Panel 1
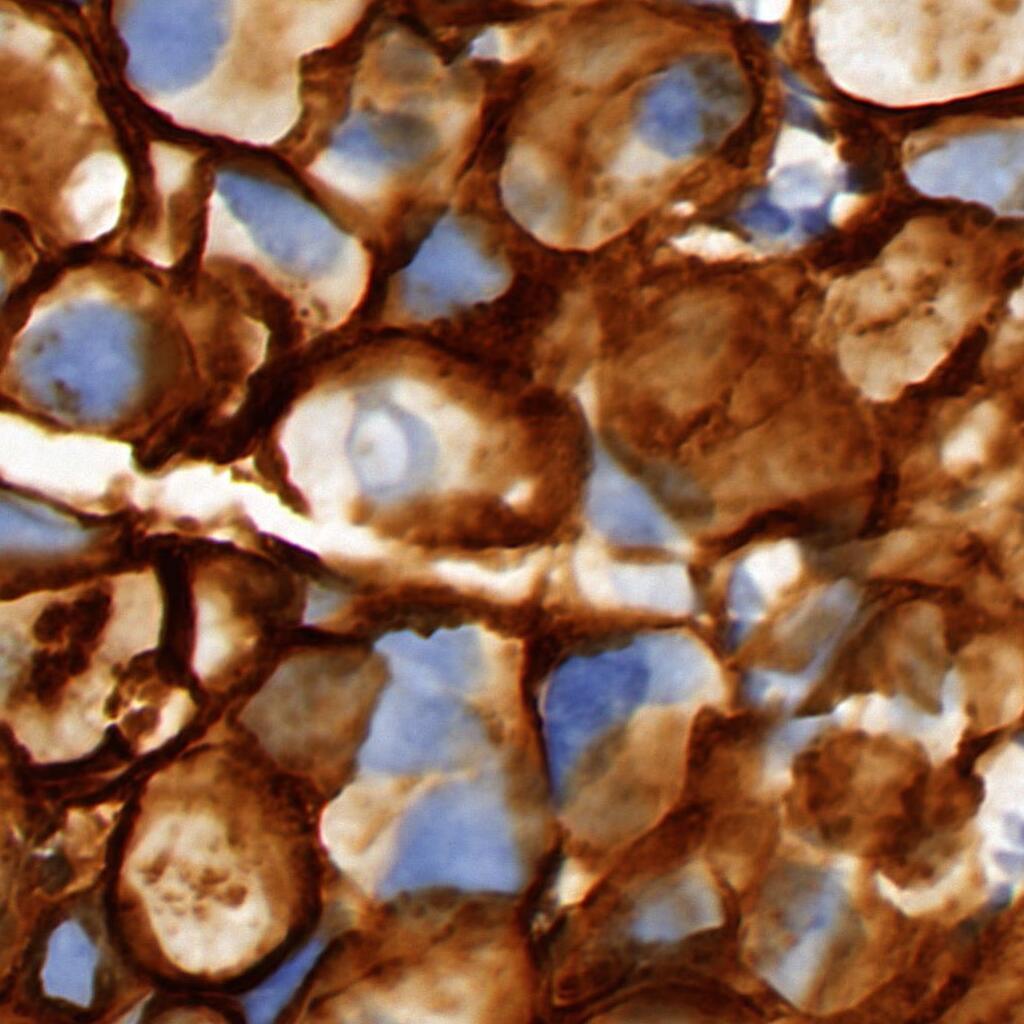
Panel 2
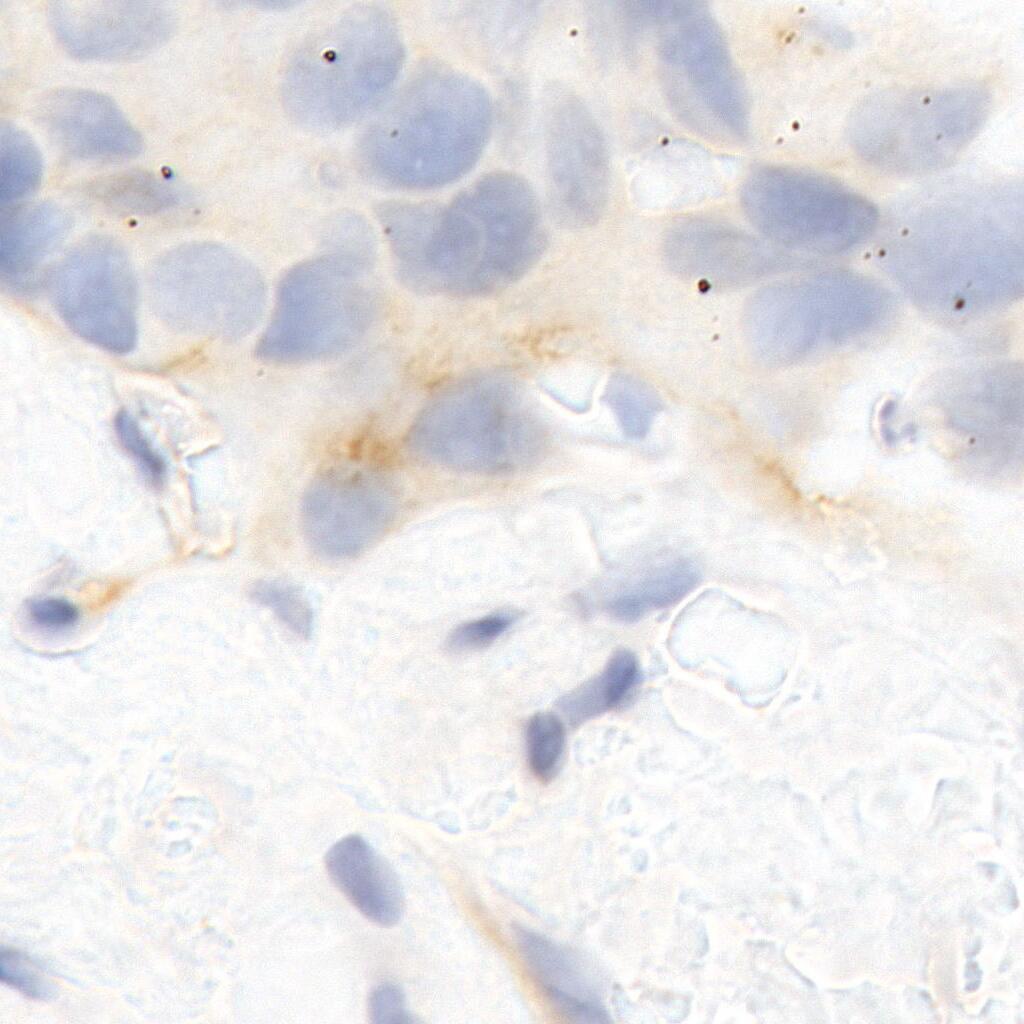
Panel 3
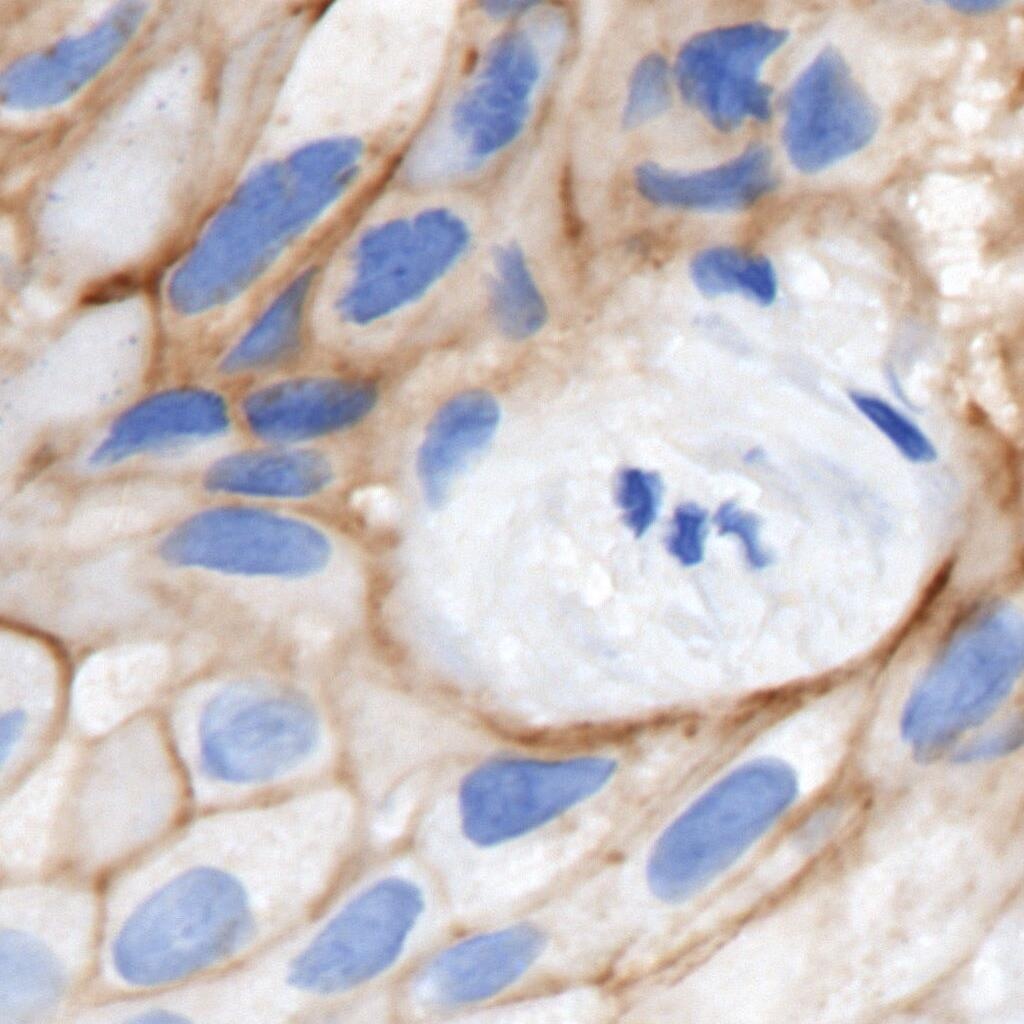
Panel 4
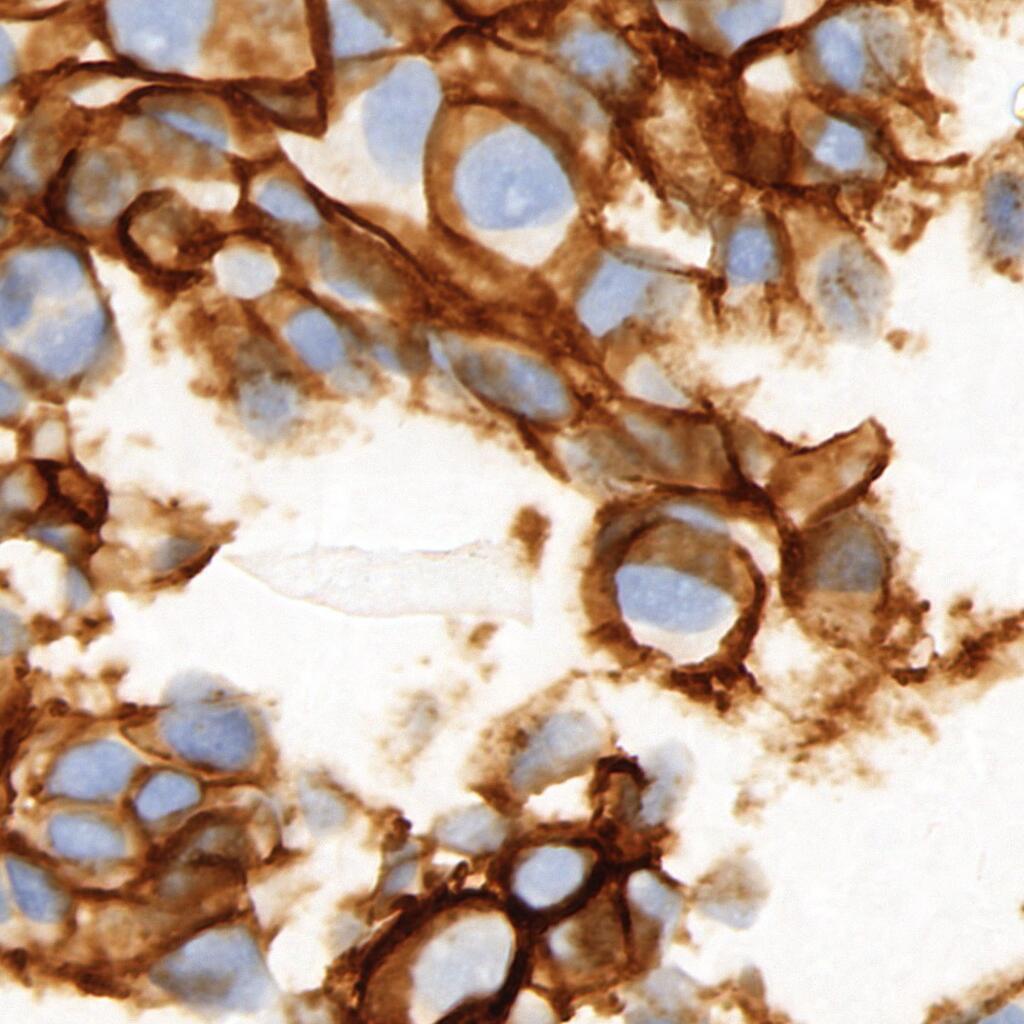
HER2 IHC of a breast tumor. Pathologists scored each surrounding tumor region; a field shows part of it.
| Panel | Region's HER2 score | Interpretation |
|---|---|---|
| 1 | 3+ | positive |
| 2 | 0 | negative |
| 3 | 2+ | equivocal |
| 4 | 3+ | positive |